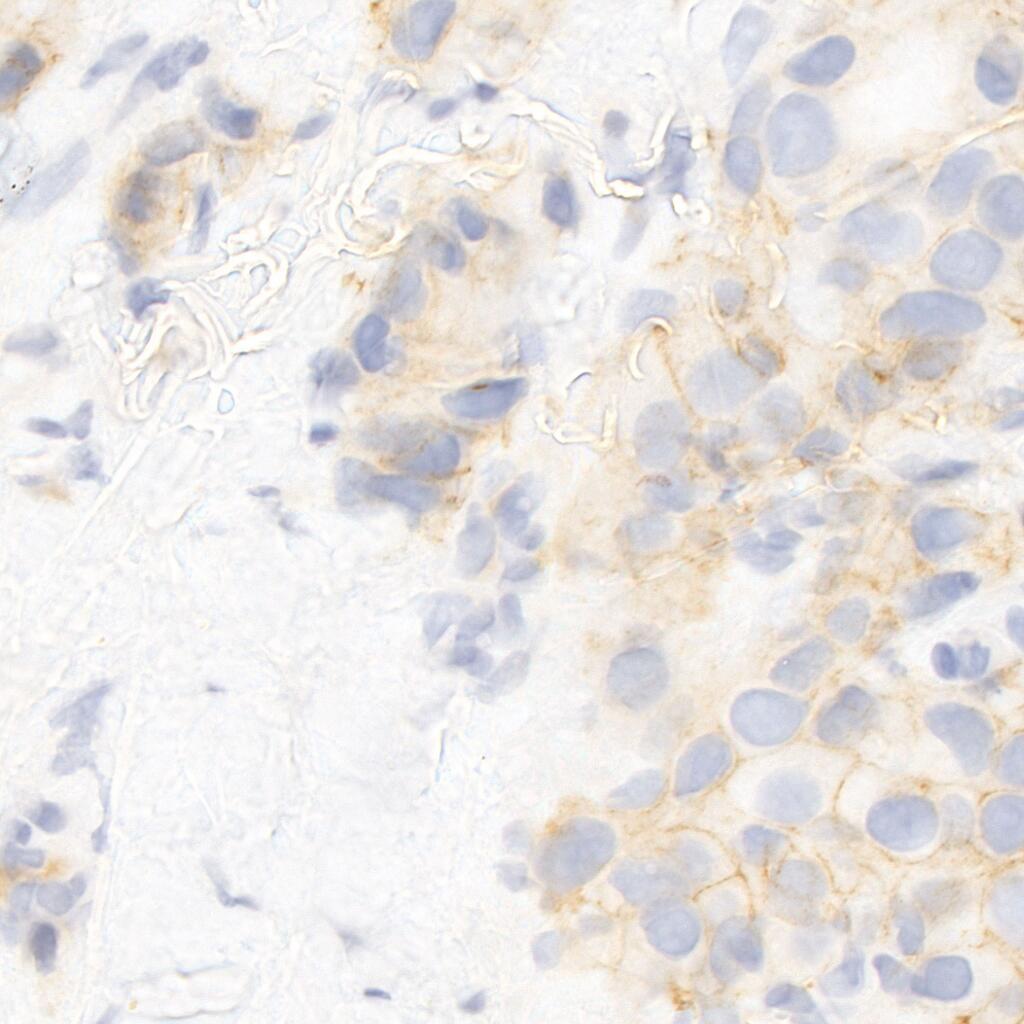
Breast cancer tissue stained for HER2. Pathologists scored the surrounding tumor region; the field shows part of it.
The region scores 1+, which is negative.